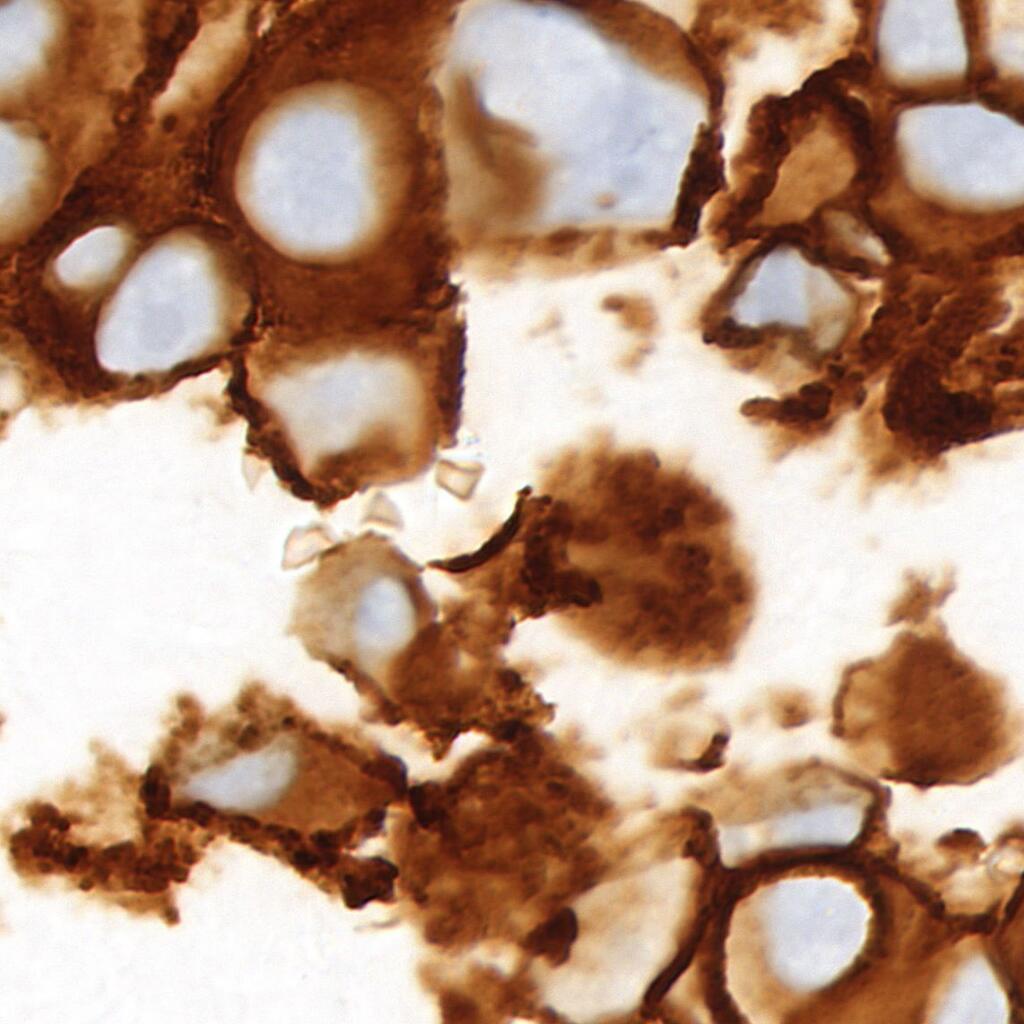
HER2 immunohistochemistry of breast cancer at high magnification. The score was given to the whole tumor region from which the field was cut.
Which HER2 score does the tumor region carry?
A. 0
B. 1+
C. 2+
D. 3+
D. 3+